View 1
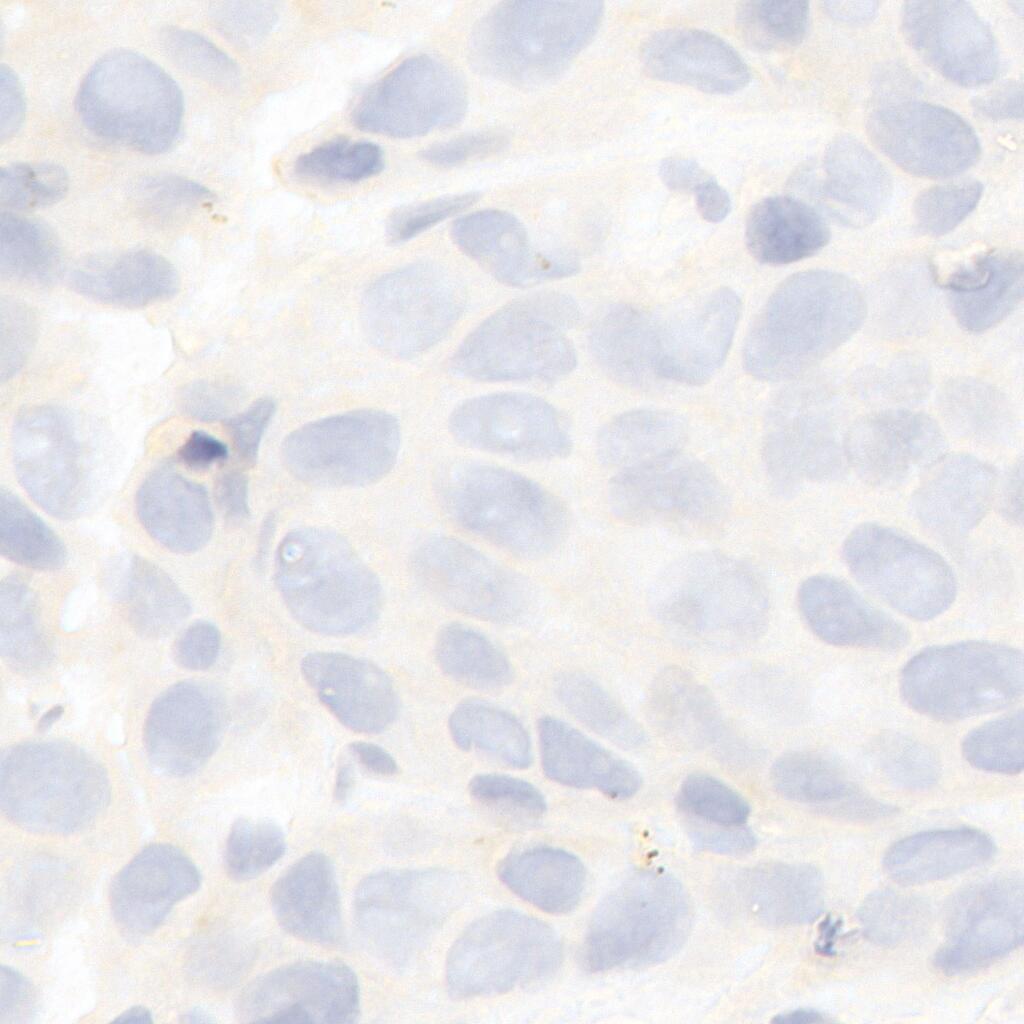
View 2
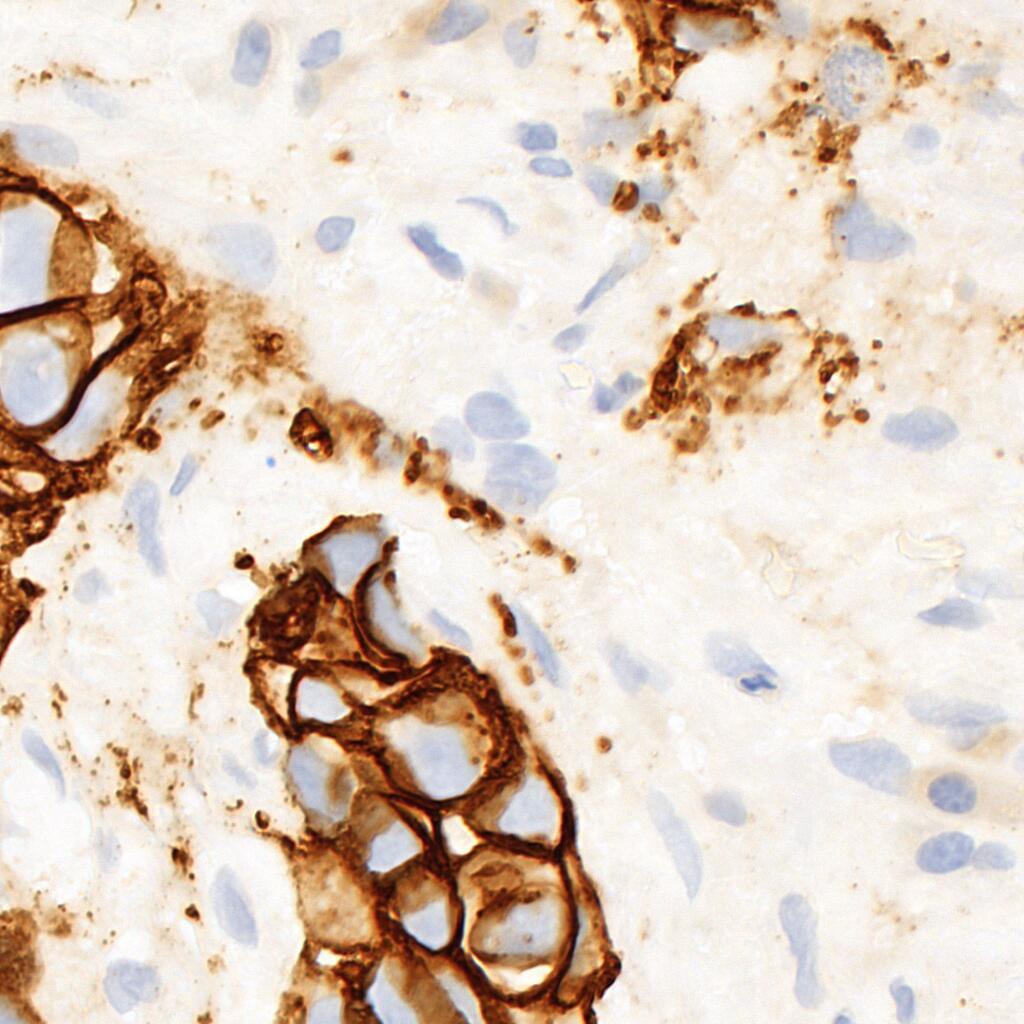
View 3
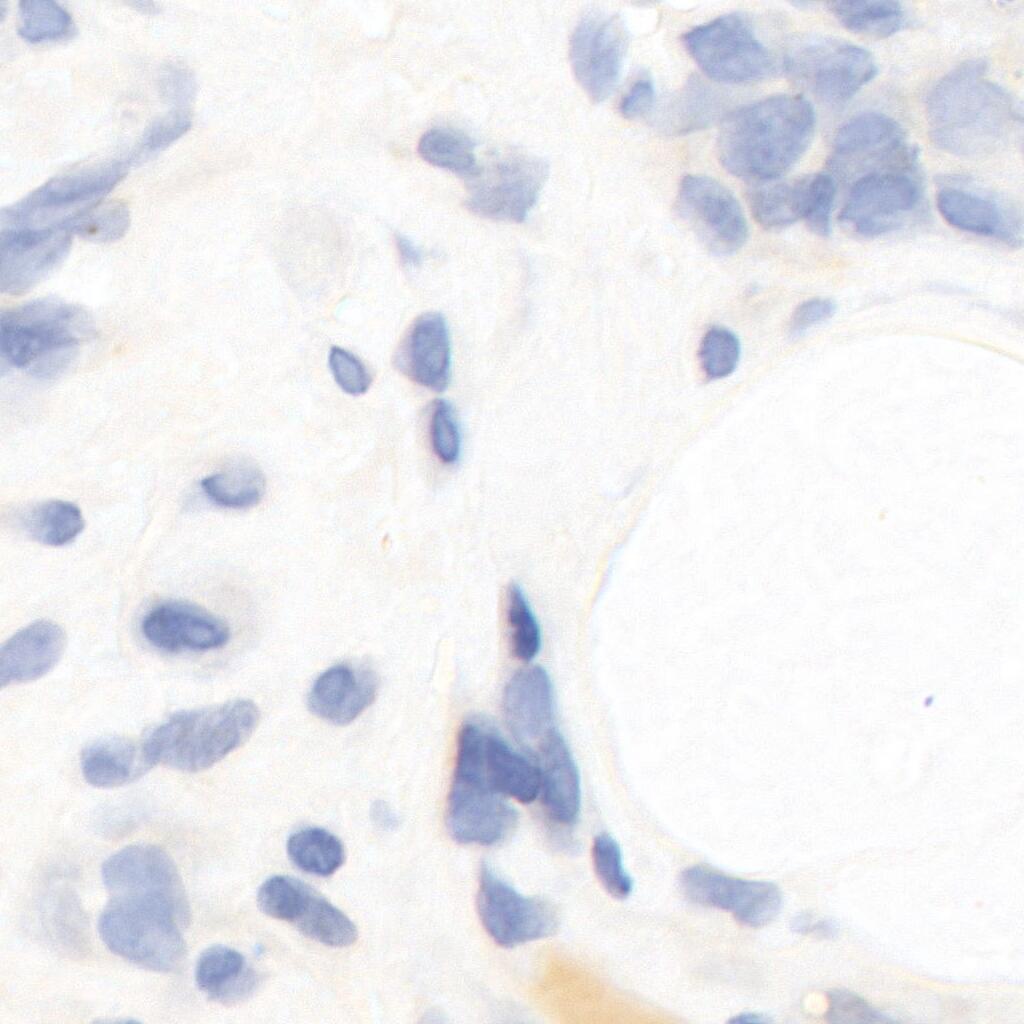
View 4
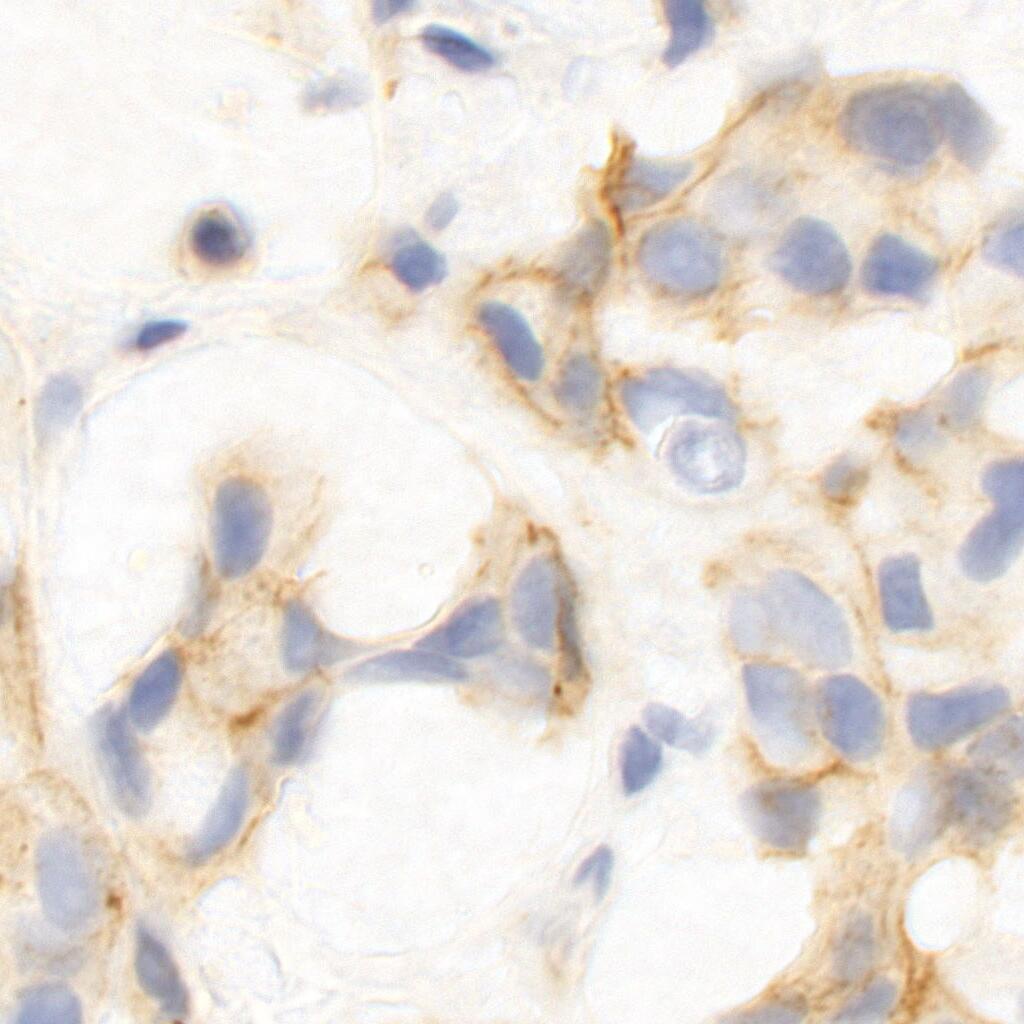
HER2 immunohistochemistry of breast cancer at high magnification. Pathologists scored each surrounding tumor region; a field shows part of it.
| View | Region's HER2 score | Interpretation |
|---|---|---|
| 1 | 0 | negative |
| 2 | 3+ | positive |
| 3 | 0 | negative |
| 4 | 1+ | negative |